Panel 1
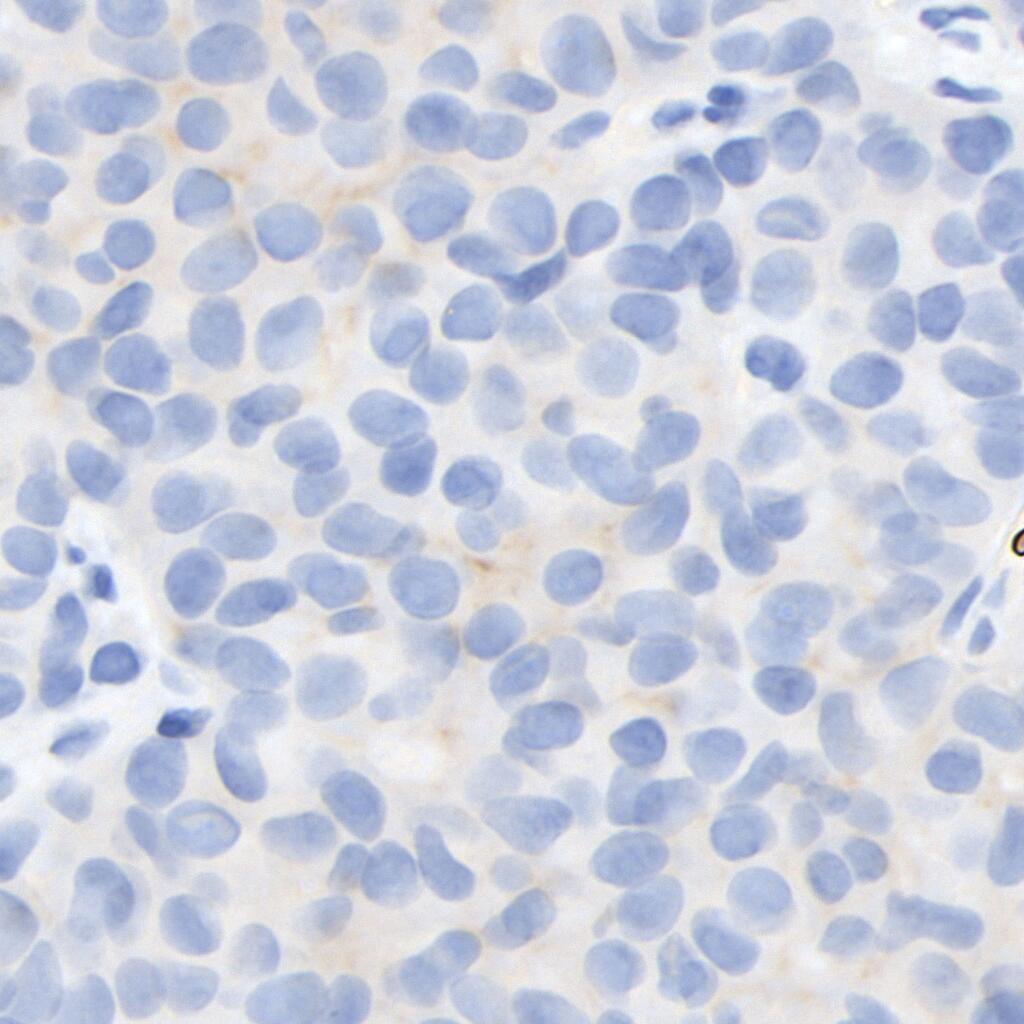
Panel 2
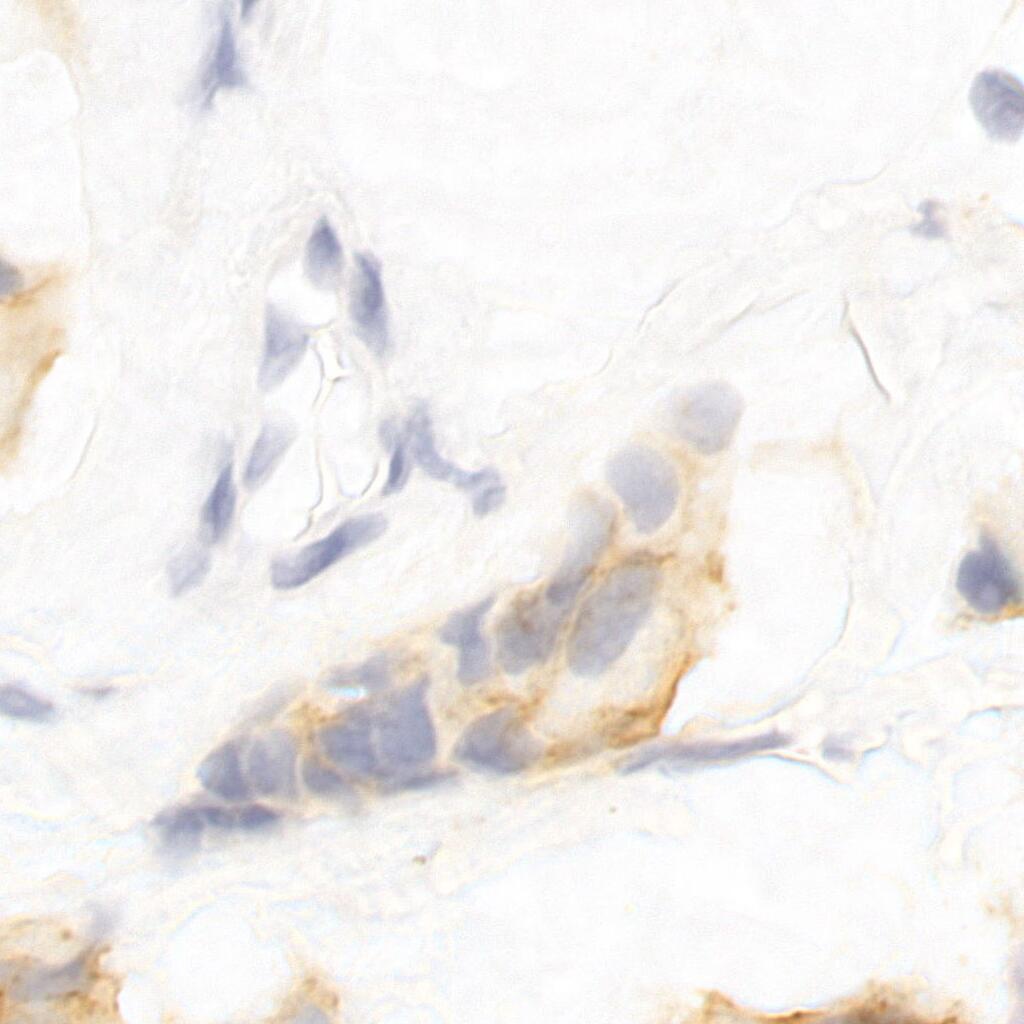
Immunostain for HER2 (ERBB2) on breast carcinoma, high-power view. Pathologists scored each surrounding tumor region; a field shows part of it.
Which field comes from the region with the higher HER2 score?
The region of Panel 2 (1+) scores higher than the region of Panel 1 (0).
Panel 1: negative.
Panel 2: negative.